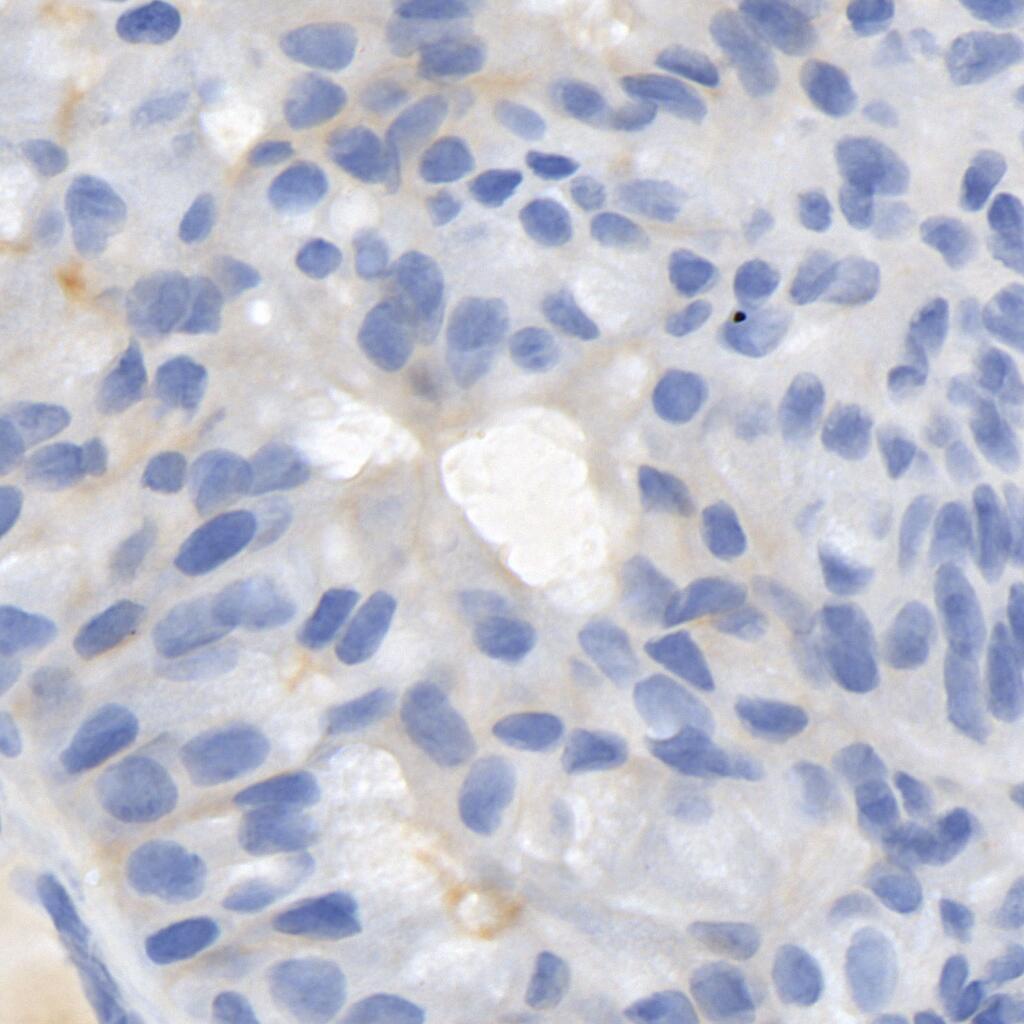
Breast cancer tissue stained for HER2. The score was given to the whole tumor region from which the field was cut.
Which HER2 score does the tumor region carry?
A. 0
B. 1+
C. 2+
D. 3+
A. 0